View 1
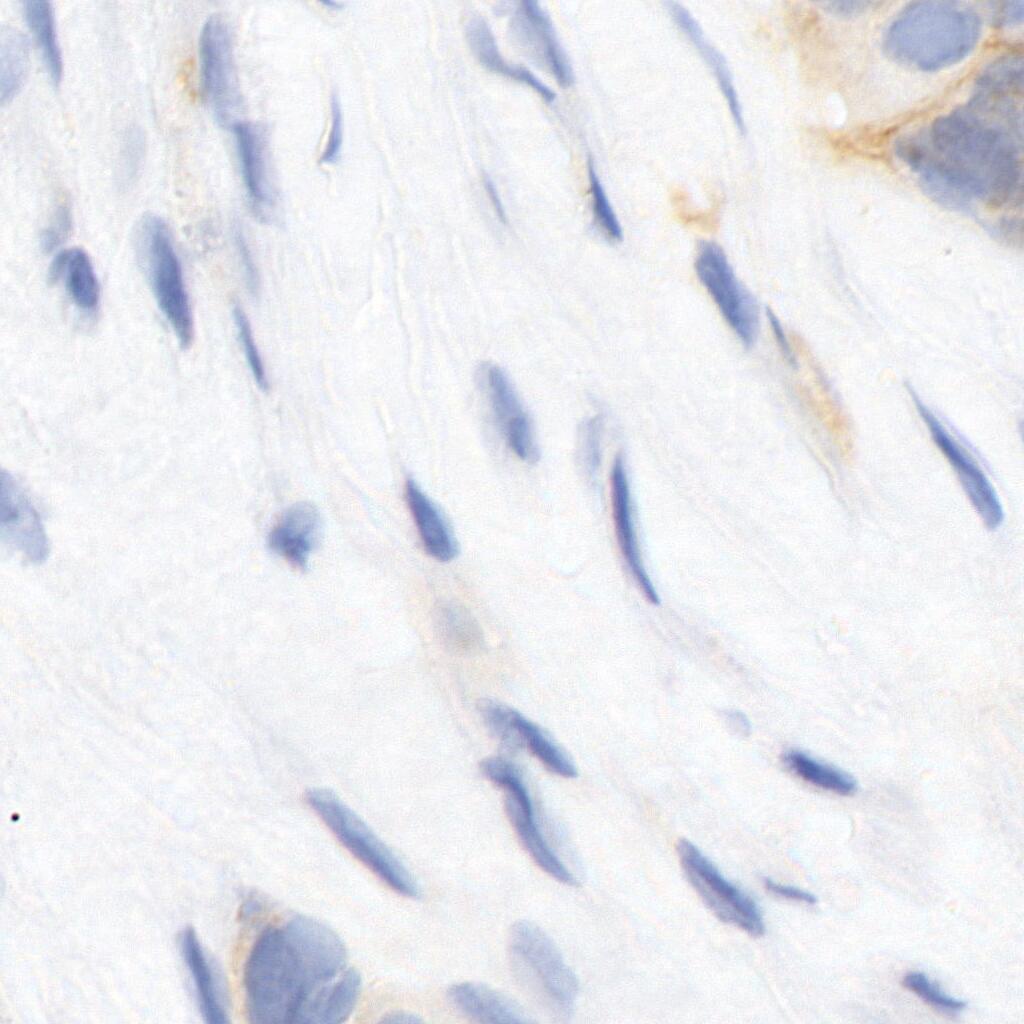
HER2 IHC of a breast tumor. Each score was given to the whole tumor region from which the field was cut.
The region scores 1+, a score defined as faint or weak, incomplete membrane staining. The result is negative.
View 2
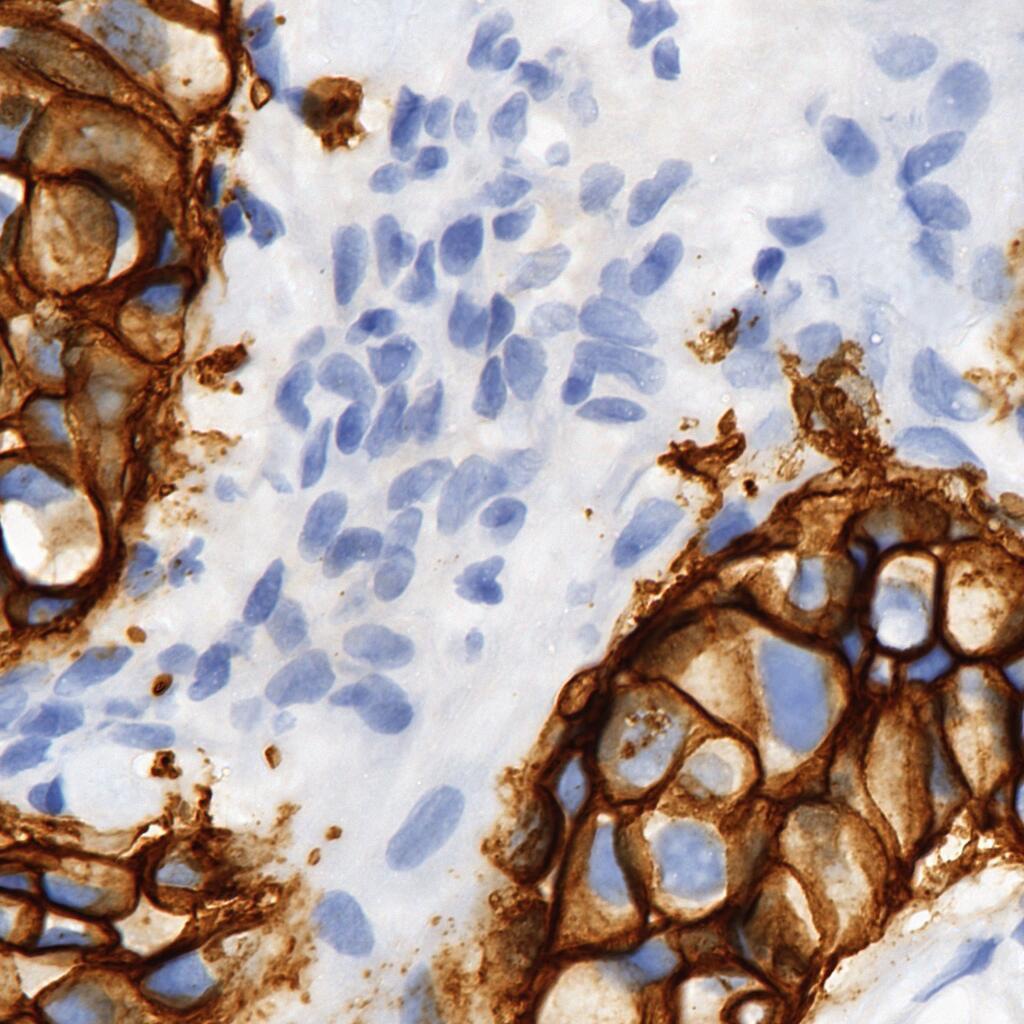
The region scores 3+, a score defined as strong, complete circumferential membrane staining in more than 10% of tumor cells. The result is positive.